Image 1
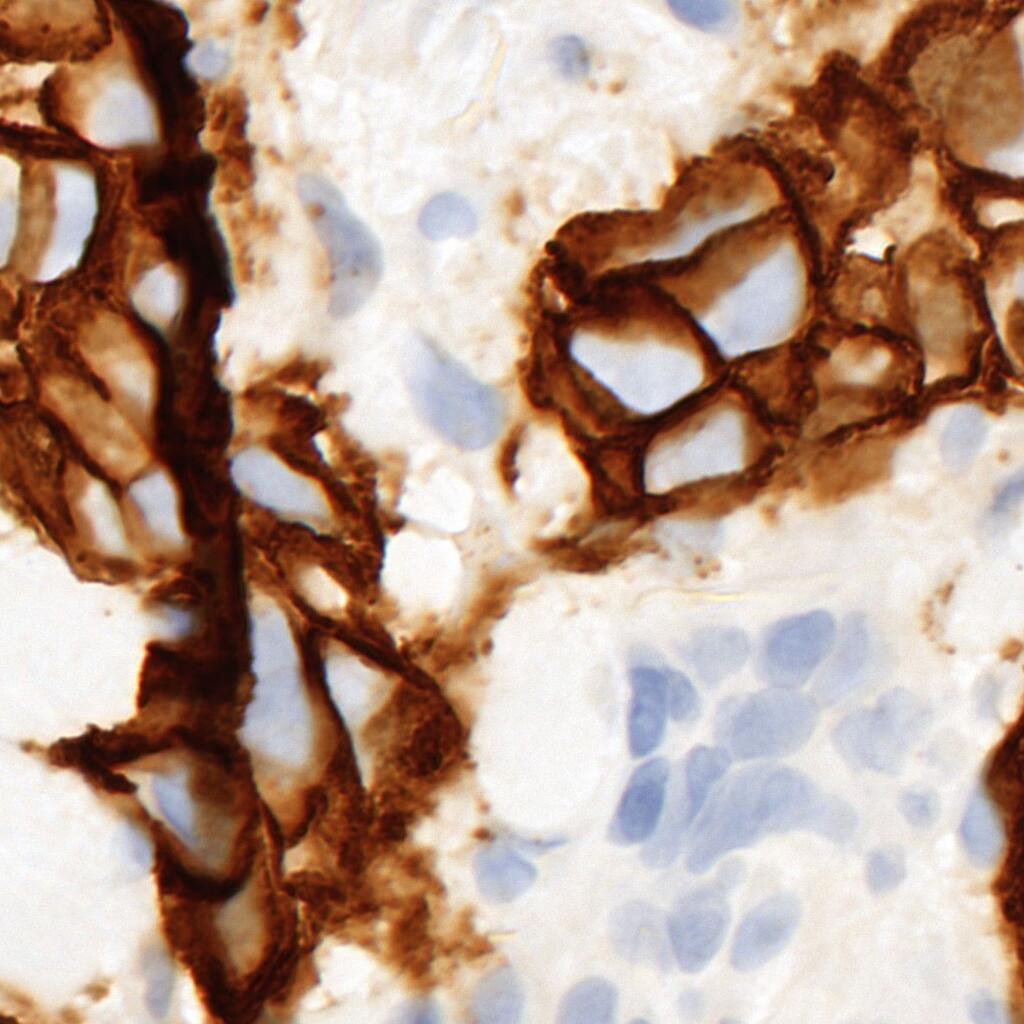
HER2 immunohistochemistry of breast cancer at high magnification.
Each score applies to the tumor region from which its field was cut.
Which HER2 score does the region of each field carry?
HER2 score of the region: 3+, positive. This score means strong, complete circumferential membrane staining in more than 10% of tumor cells.
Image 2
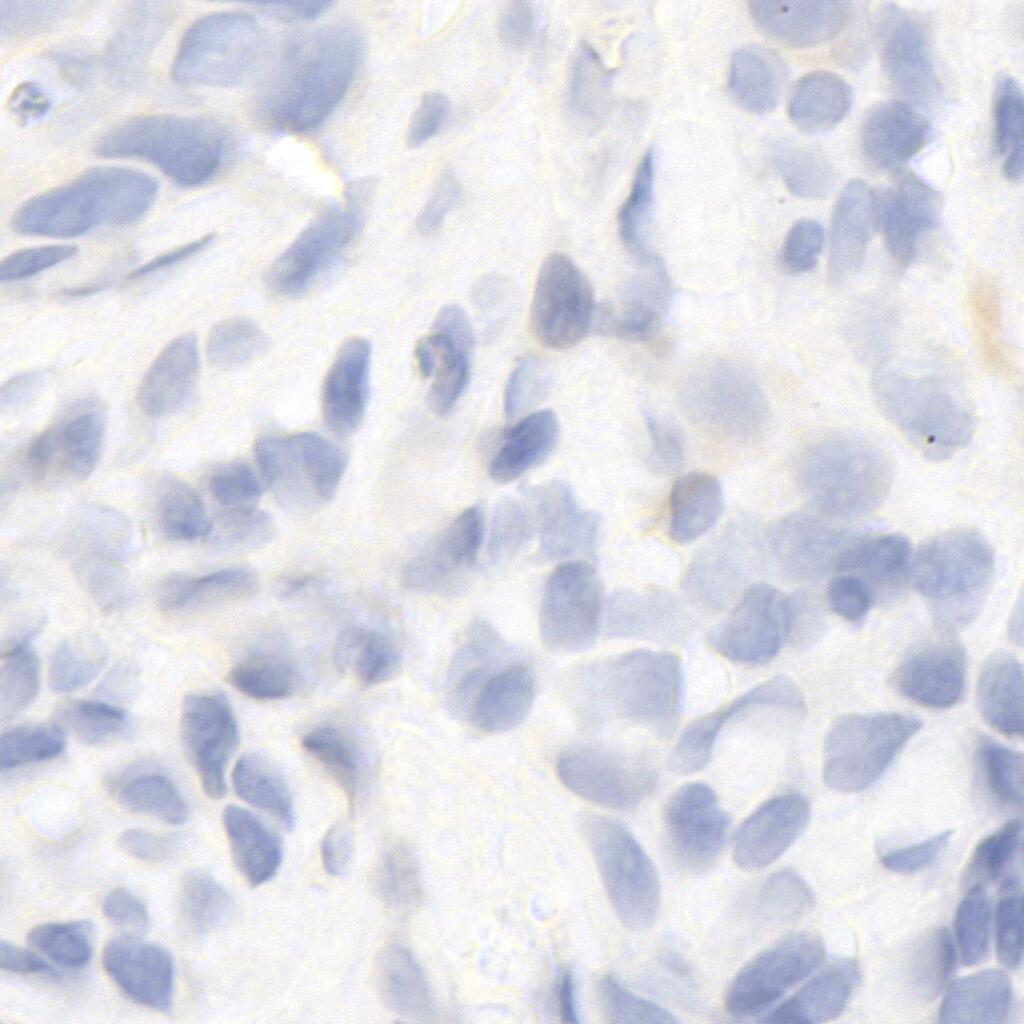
The region scores 0, which is negative.